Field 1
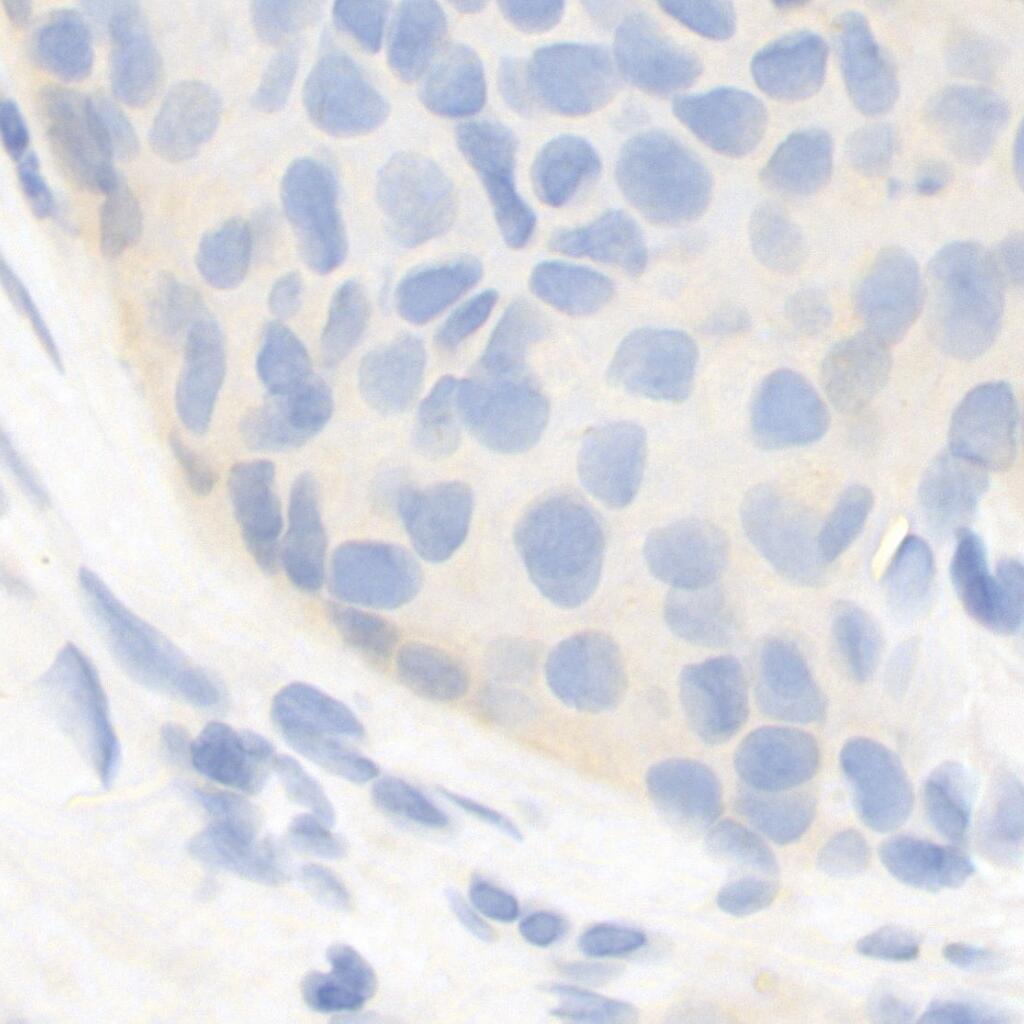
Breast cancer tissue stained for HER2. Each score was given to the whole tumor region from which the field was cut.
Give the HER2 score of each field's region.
IHC score of the tumor region: 0, negative.
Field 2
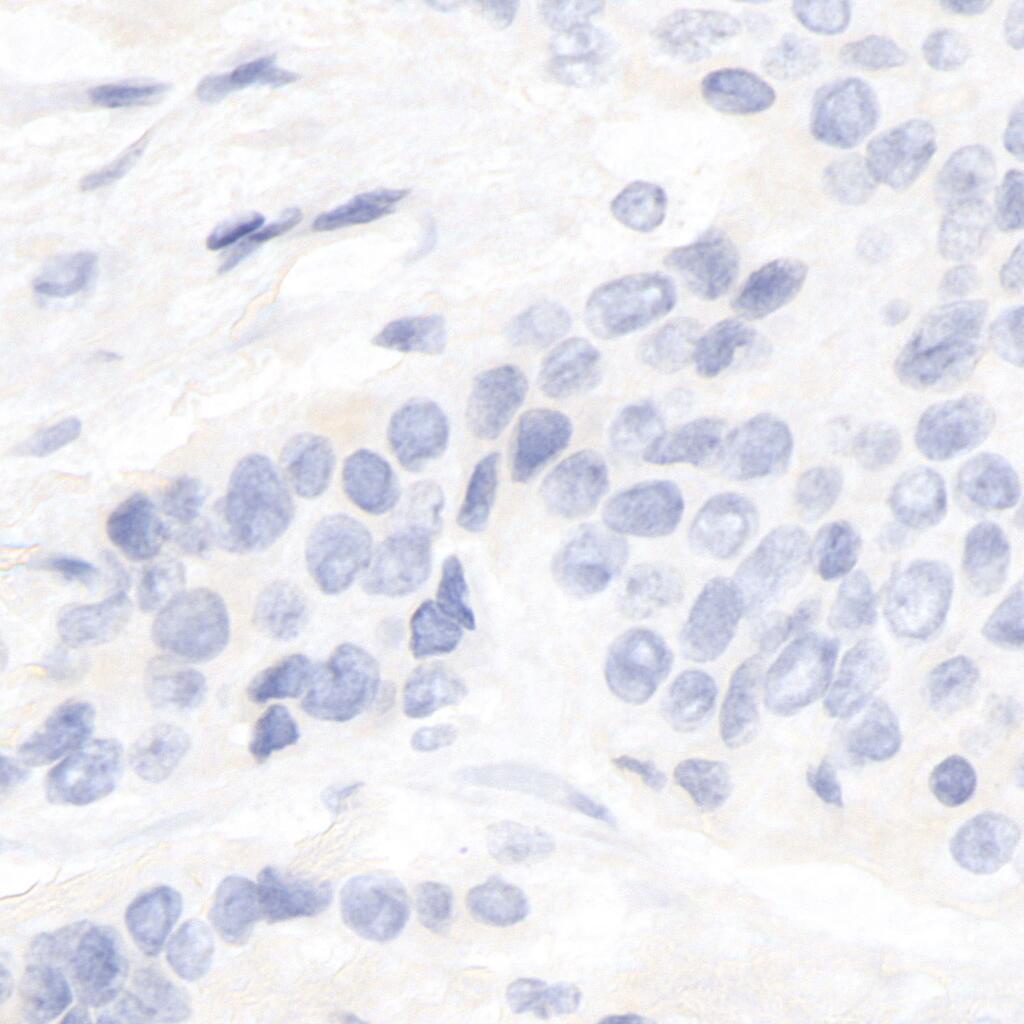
HER2 score of the region: 0 (negative).